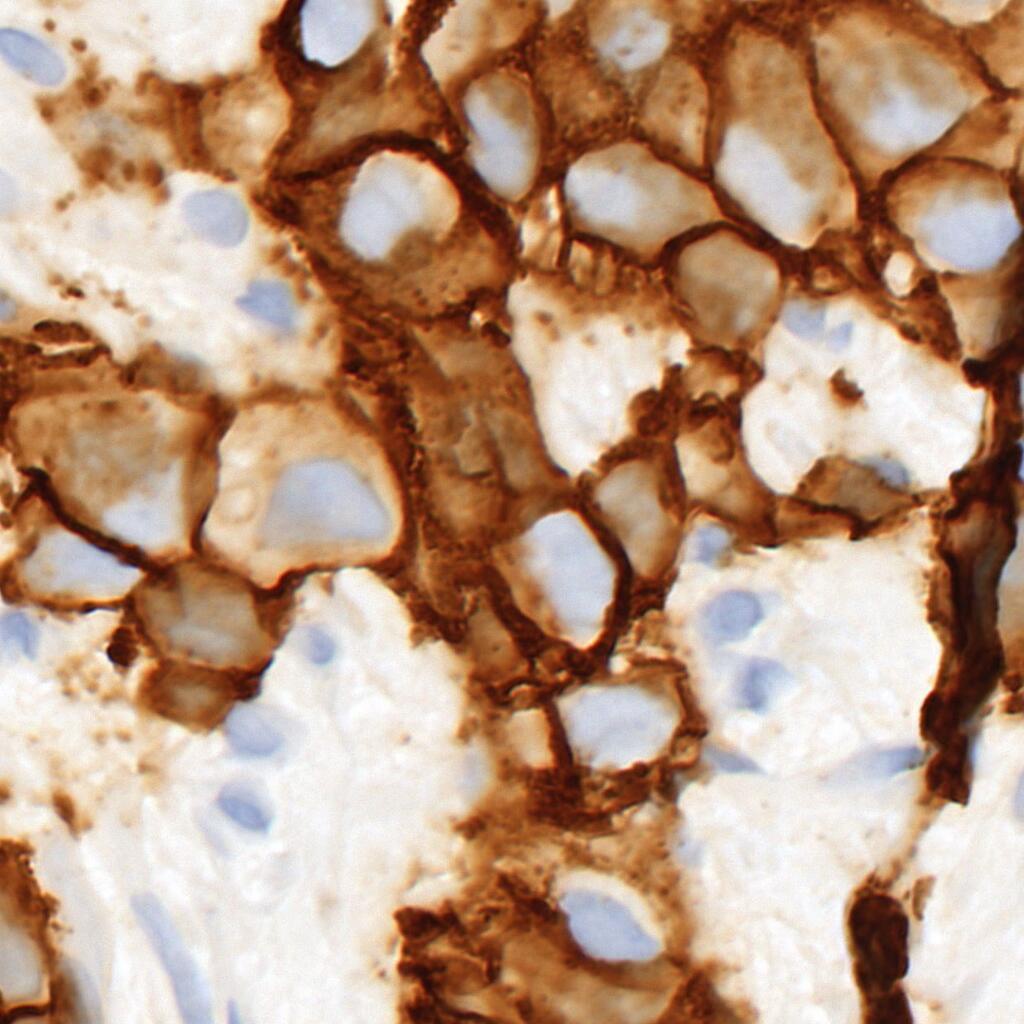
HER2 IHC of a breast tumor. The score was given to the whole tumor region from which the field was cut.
IHC score of the tumor region: 3+, positive.